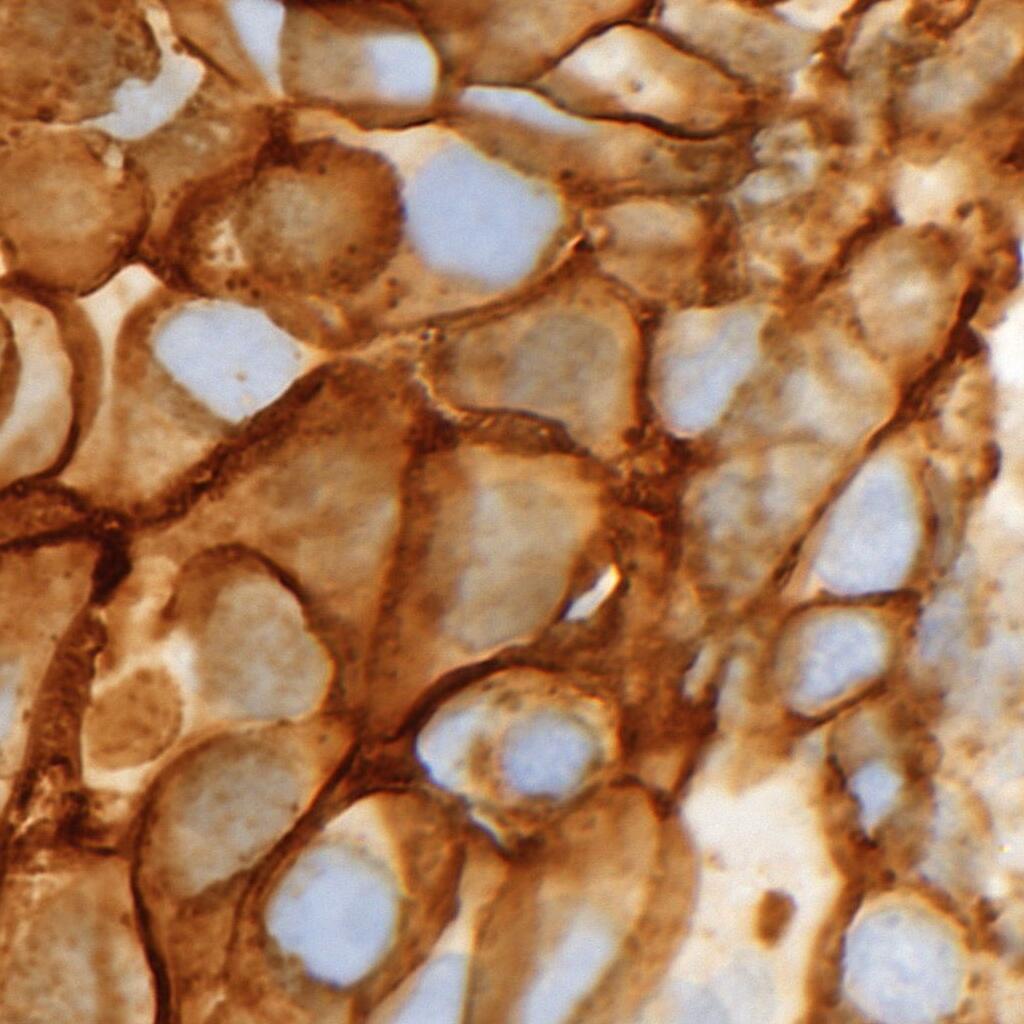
HER2 IHC of a breast tumor.
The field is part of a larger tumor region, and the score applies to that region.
{"region_her2_ihc_score": "3+", "interpretation": "positive"}